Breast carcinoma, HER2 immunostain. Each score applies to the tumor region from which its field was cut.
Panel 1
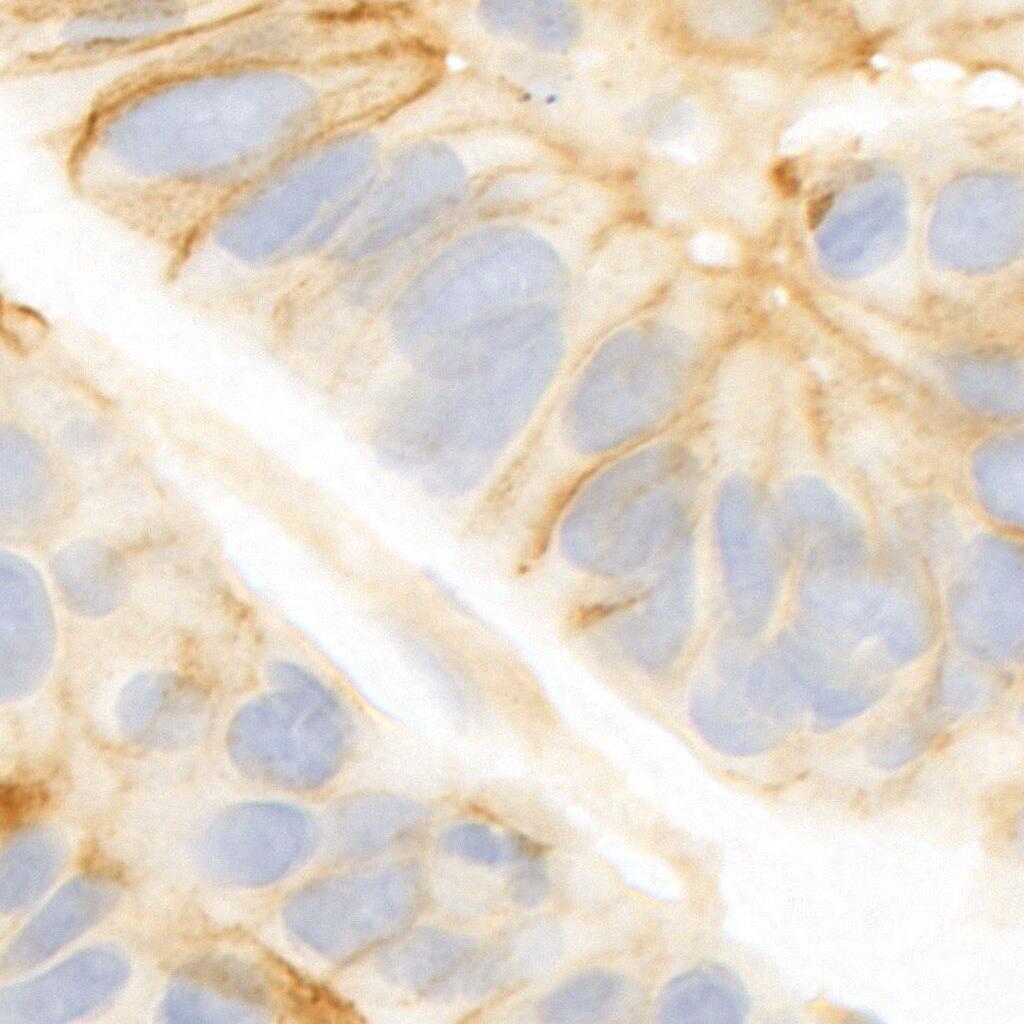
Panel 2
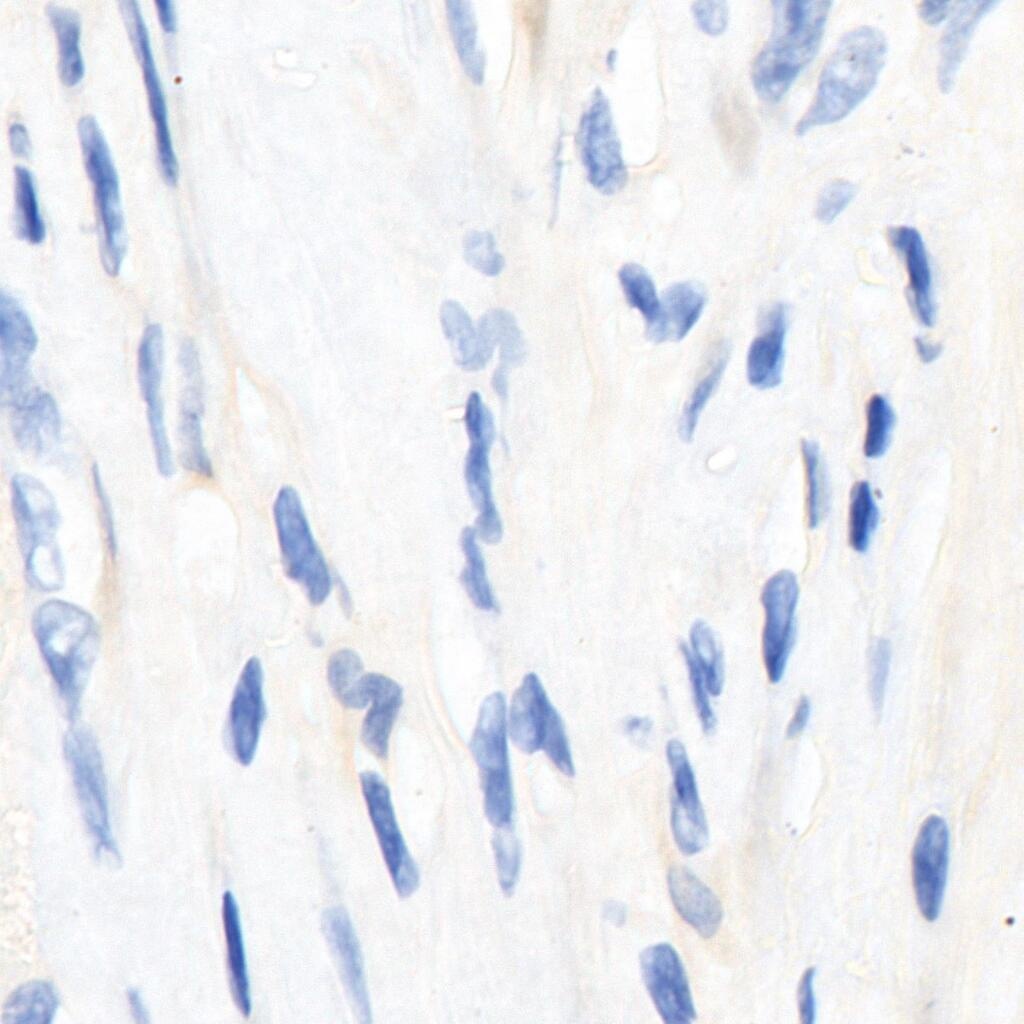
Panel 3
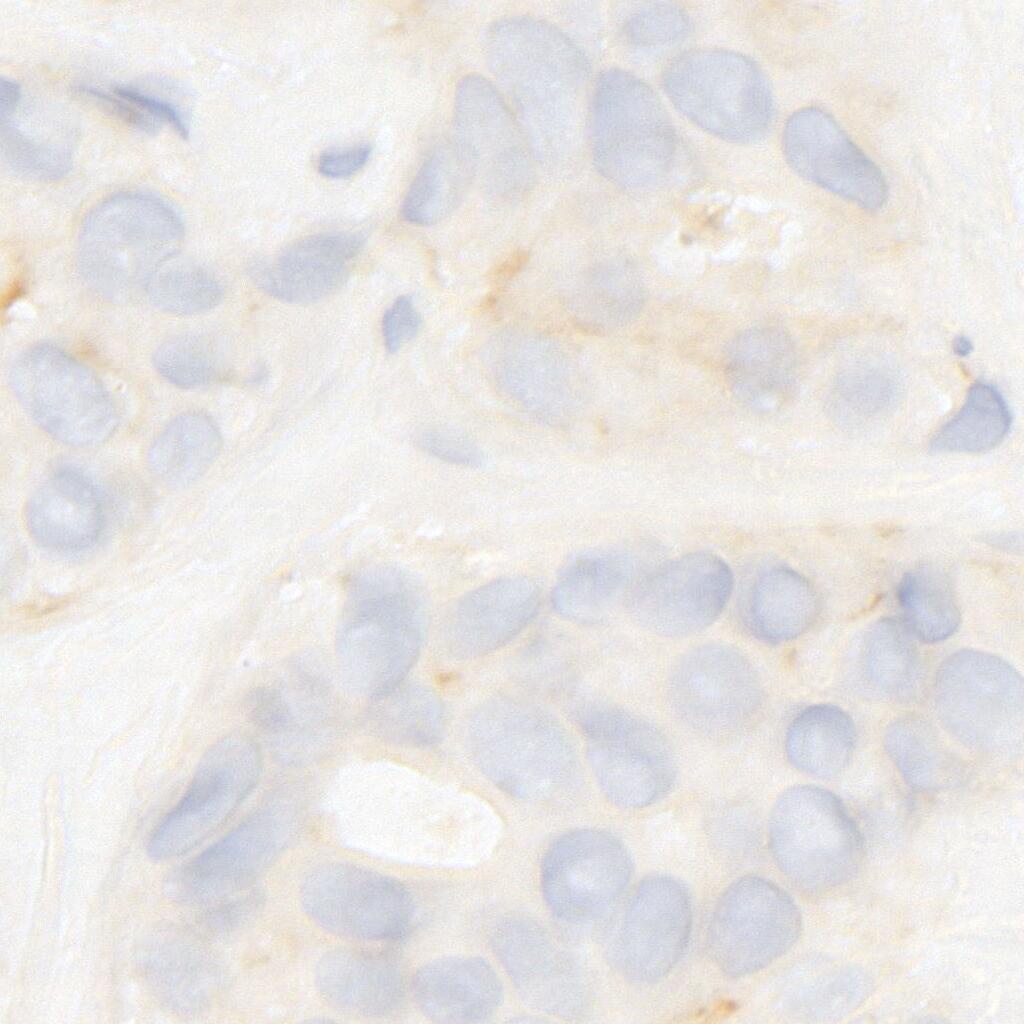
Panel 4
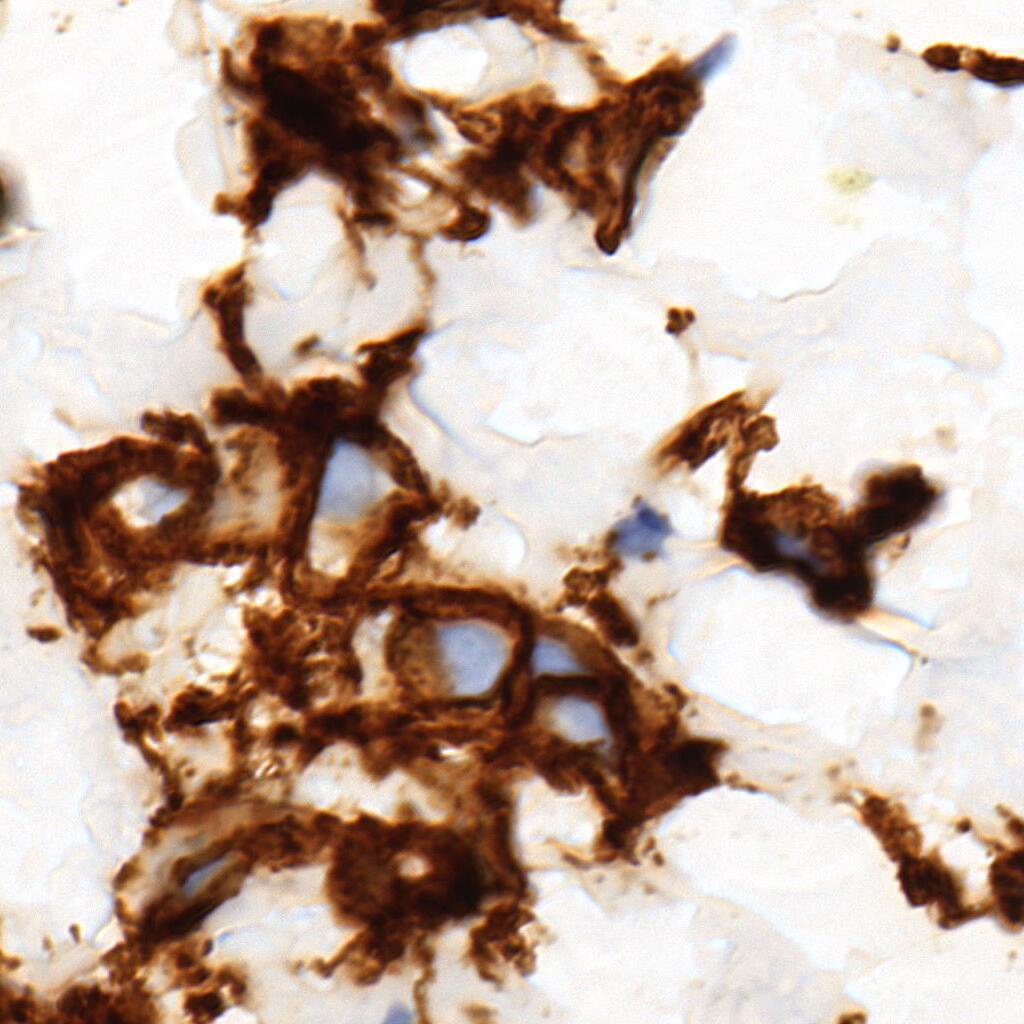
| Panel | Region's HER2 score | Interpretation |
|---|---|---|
| 1 | 1+ | negative |
| 2 | 0 | negative |
| 3 | 0 | negative |
| 4 | 3+ | positive |